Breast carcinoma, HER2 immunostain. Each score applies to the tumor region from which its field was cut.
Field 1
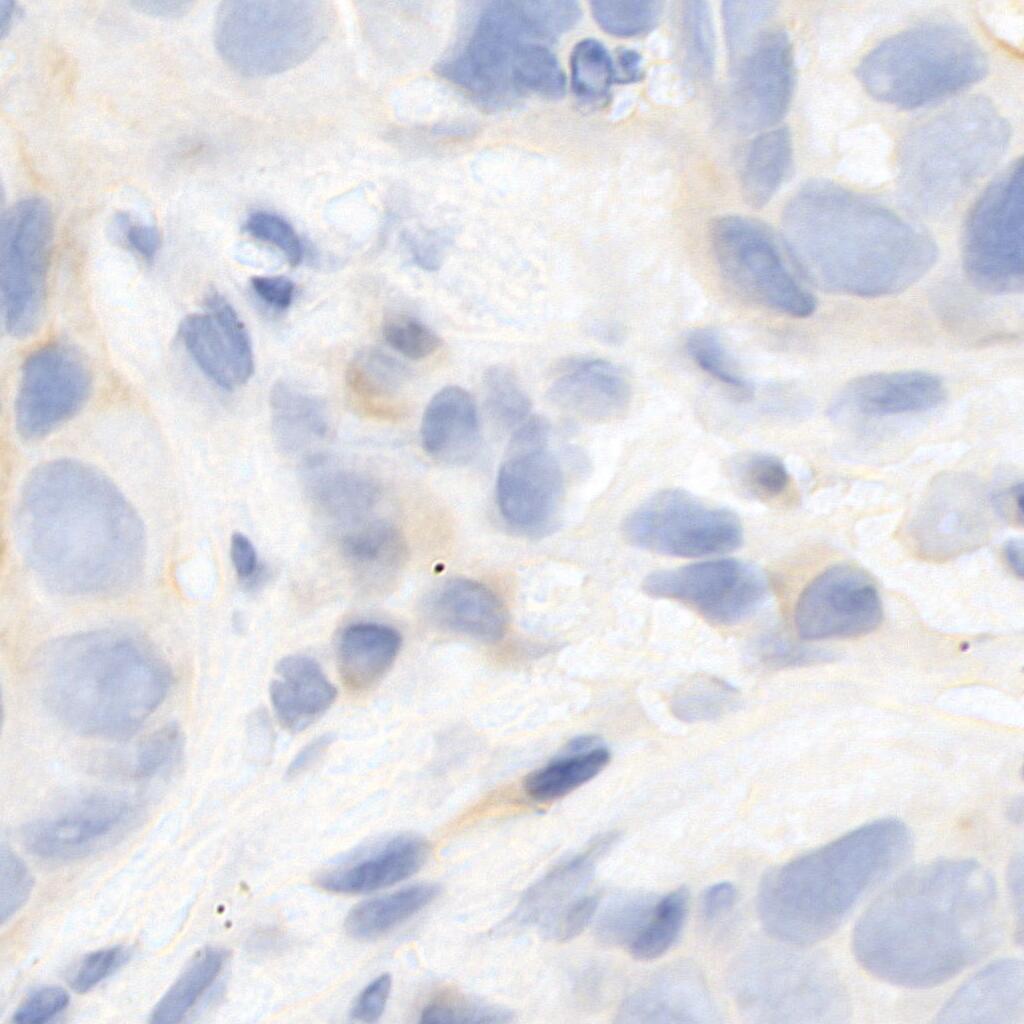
Region's HER2 IHC score: 0 (negative).
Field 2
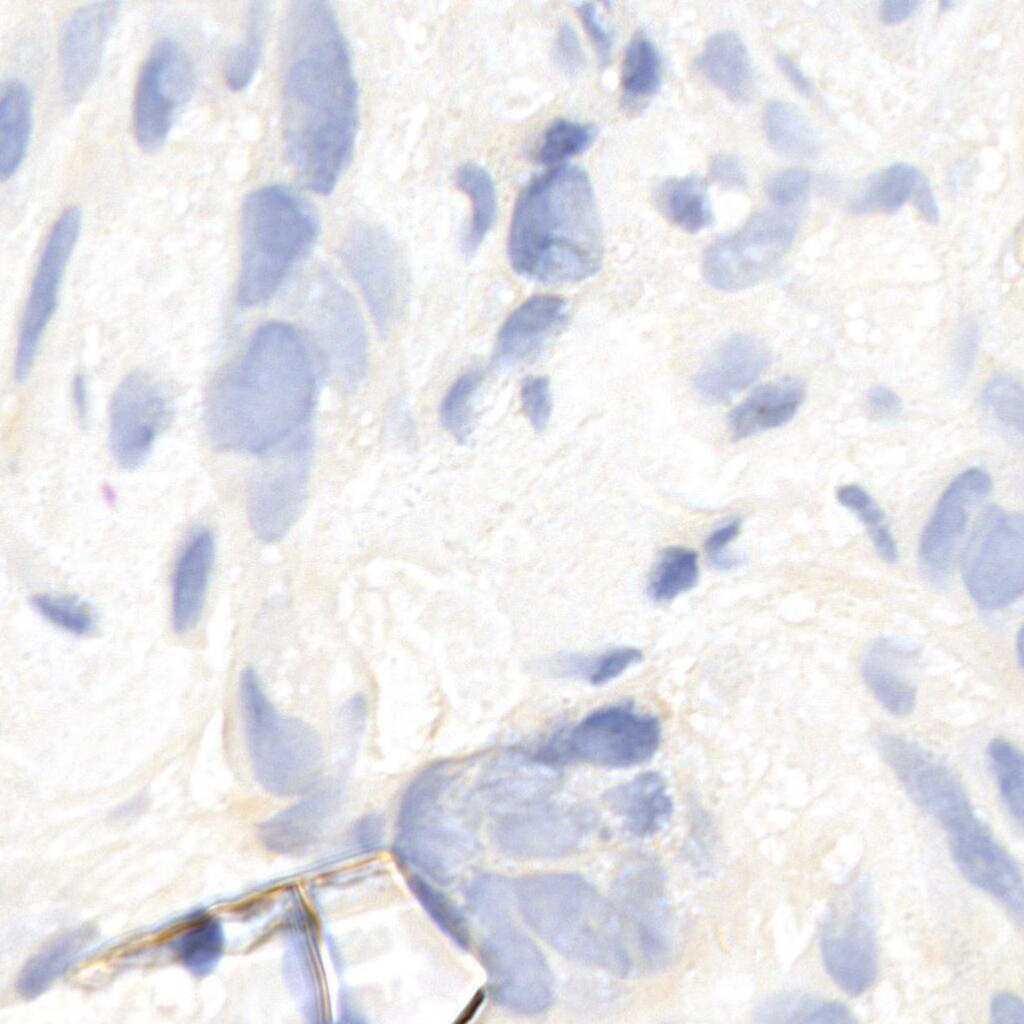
The region is negative for HER2 by immunohistochemistry (score 0).
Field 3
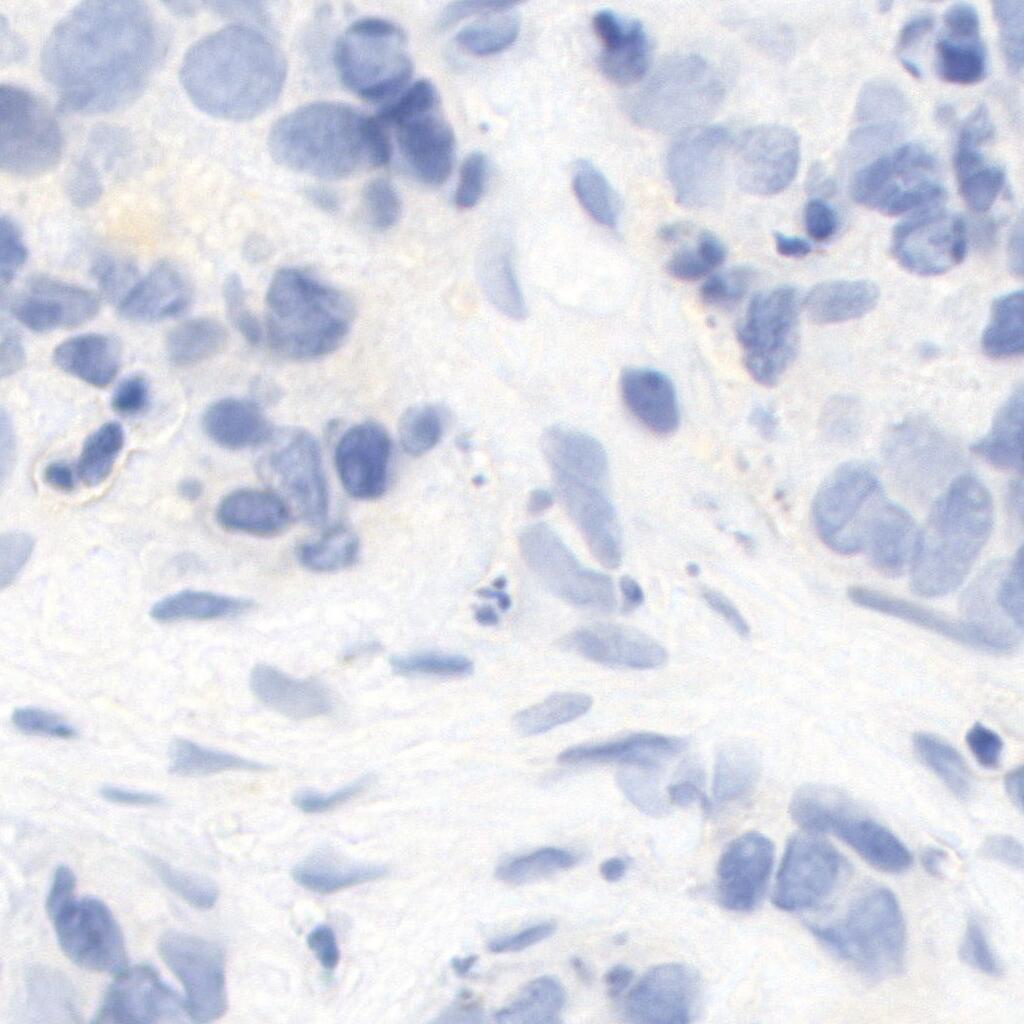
The region scores 0, which is negative.
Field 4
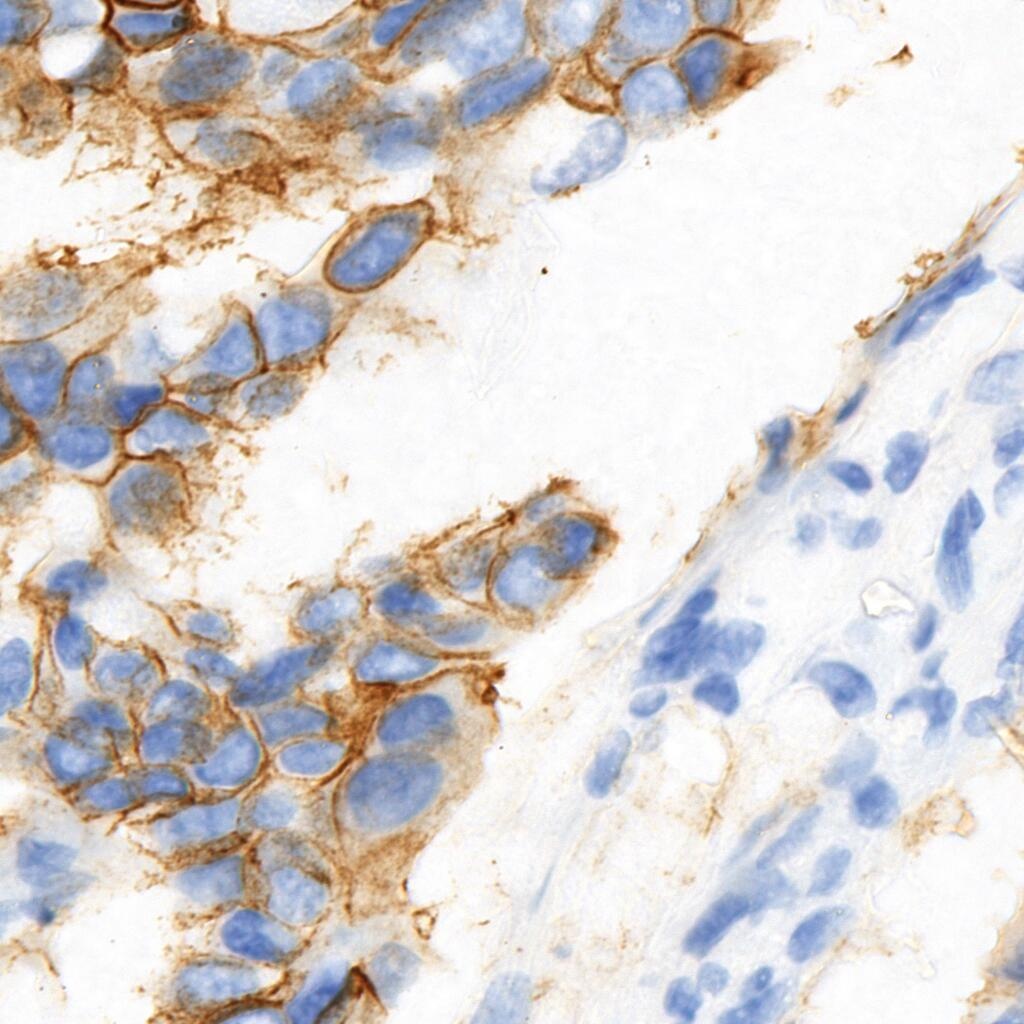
The region scores 2+, a score defined as weak to moderate circumferential membrane staining in over 10% of tumor cells. The result is equivocal.